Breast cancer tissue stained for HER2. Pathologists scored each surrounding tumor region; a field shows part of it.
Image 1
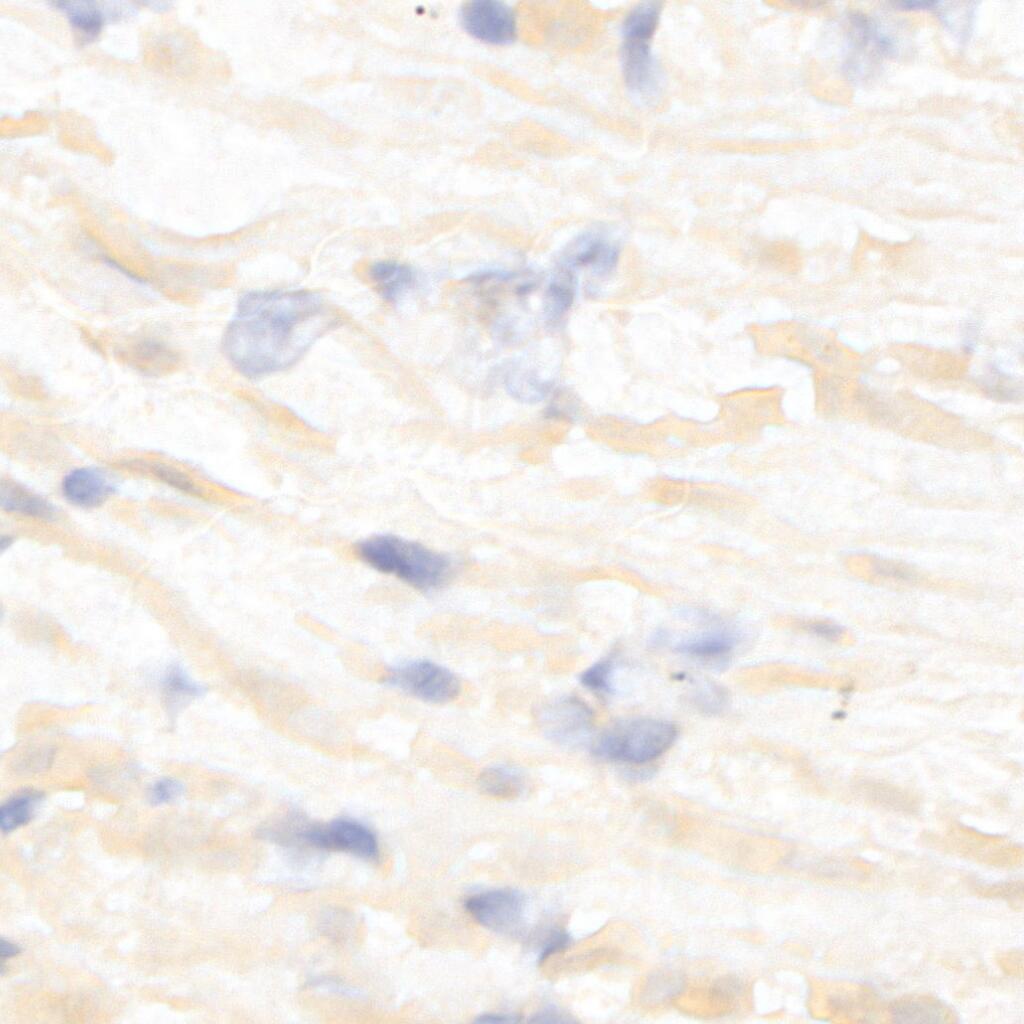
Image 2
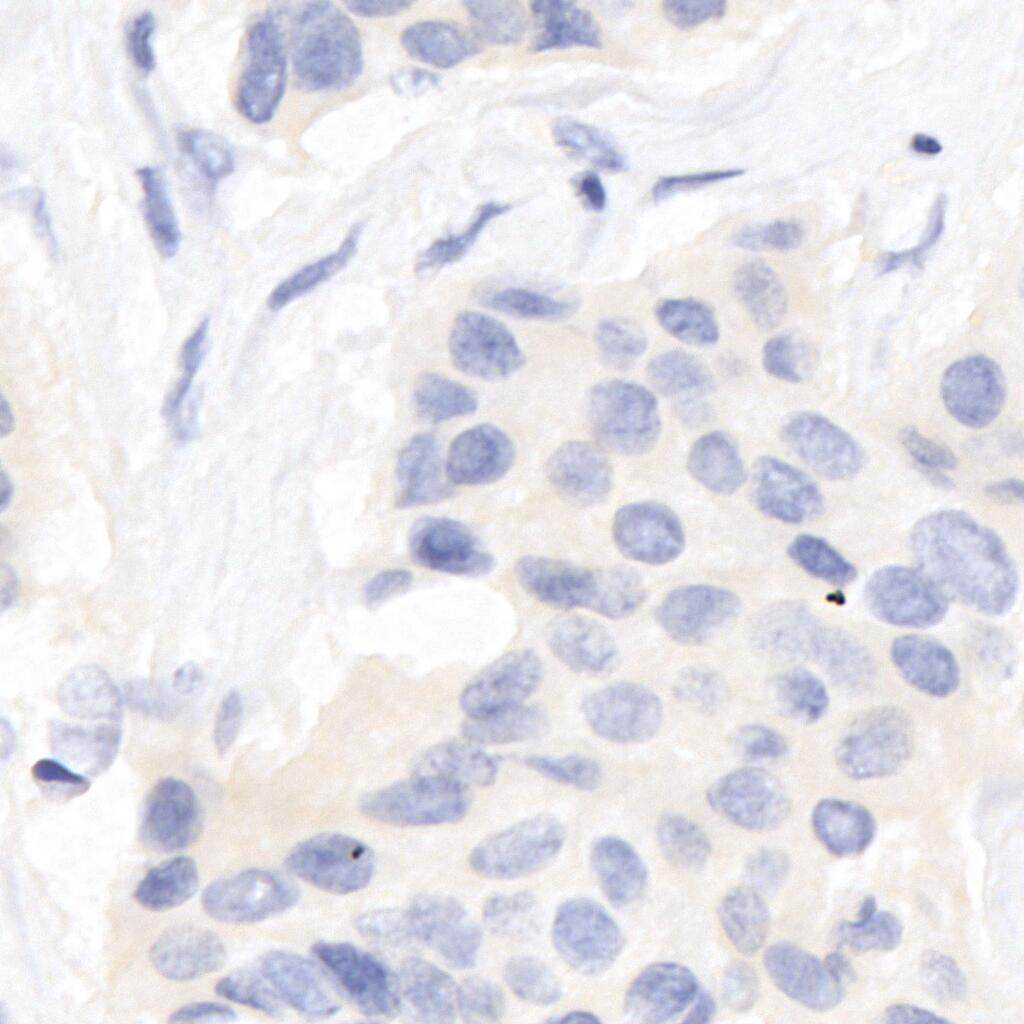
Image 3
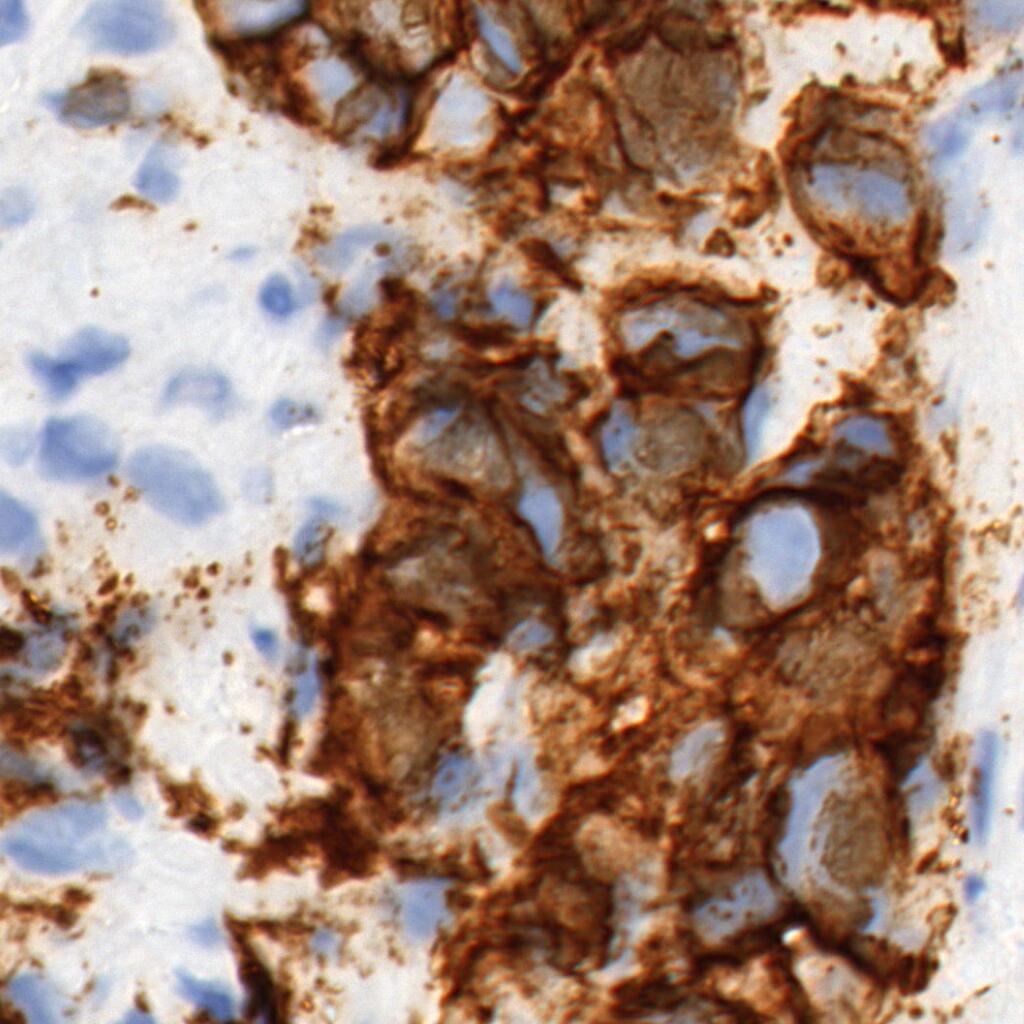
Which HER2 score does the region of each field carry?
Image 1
The region scores 0, which is negative.
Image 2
The region is negative for HER2 by immunohistochemistry (score 0).
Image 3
The region scores 3+, a score defined as strong, complete circumferential membrane staining in more than 10% of tumor cells. The result is positive.